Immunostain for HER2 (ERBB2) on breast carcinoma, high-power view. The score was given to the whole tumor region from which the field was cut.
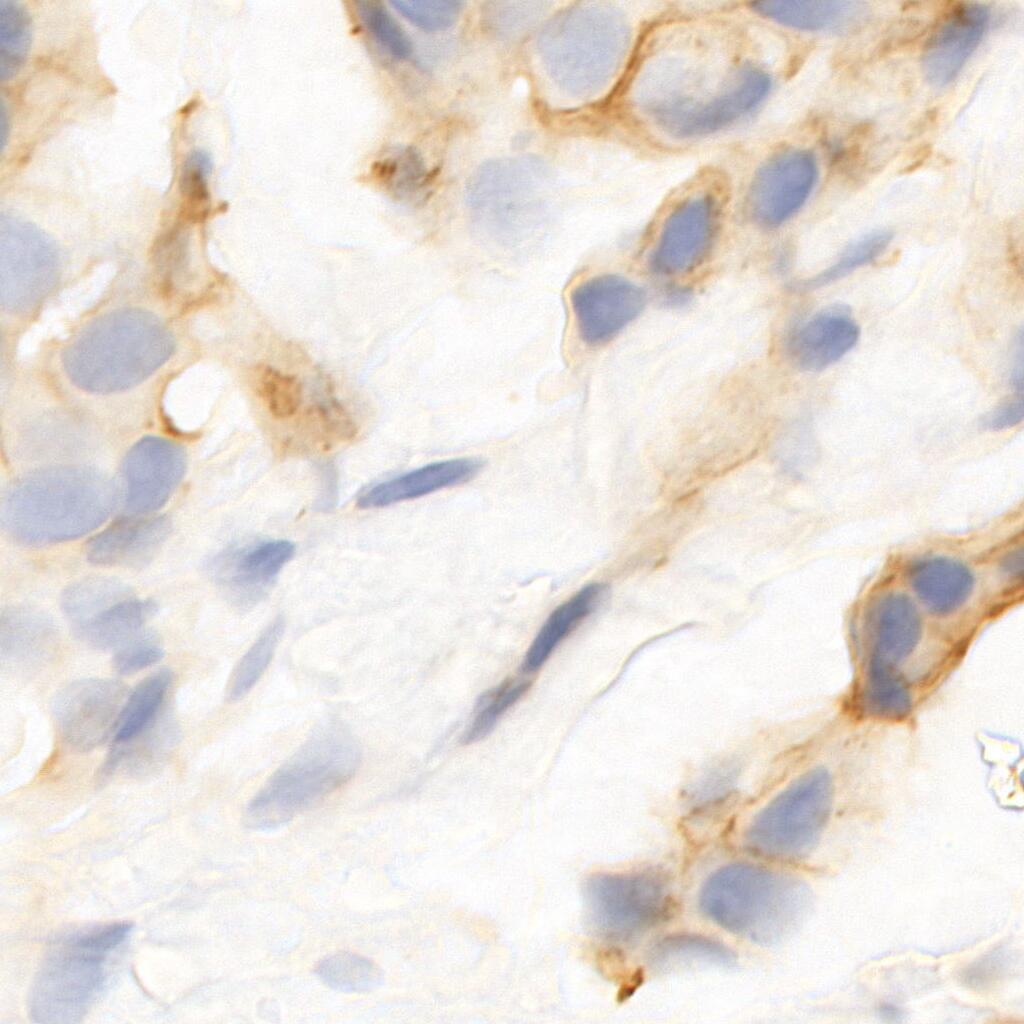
The region scores 1+, a score defined as faint or weak, incomplete membrane staining. The result is negative. One field does not decide a patient's score, which is read over all tumor cells in the specimen.